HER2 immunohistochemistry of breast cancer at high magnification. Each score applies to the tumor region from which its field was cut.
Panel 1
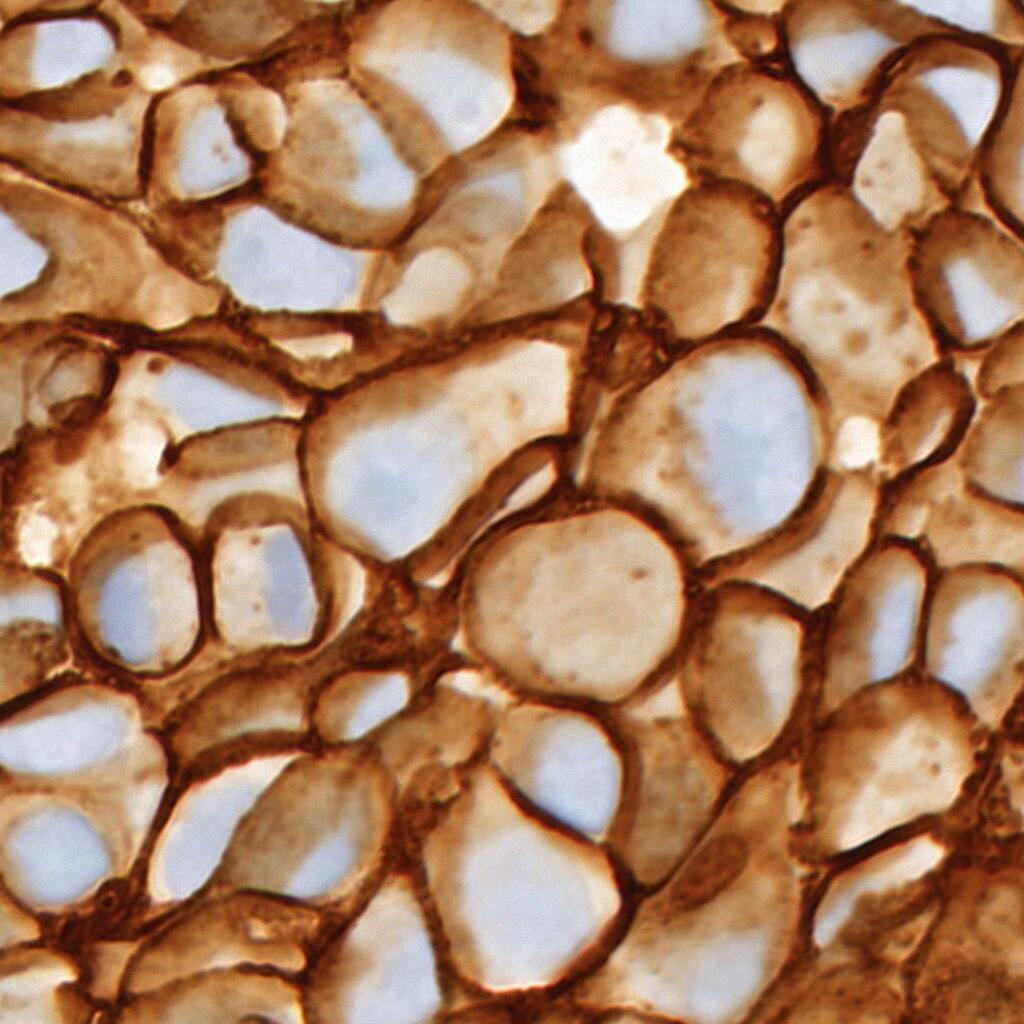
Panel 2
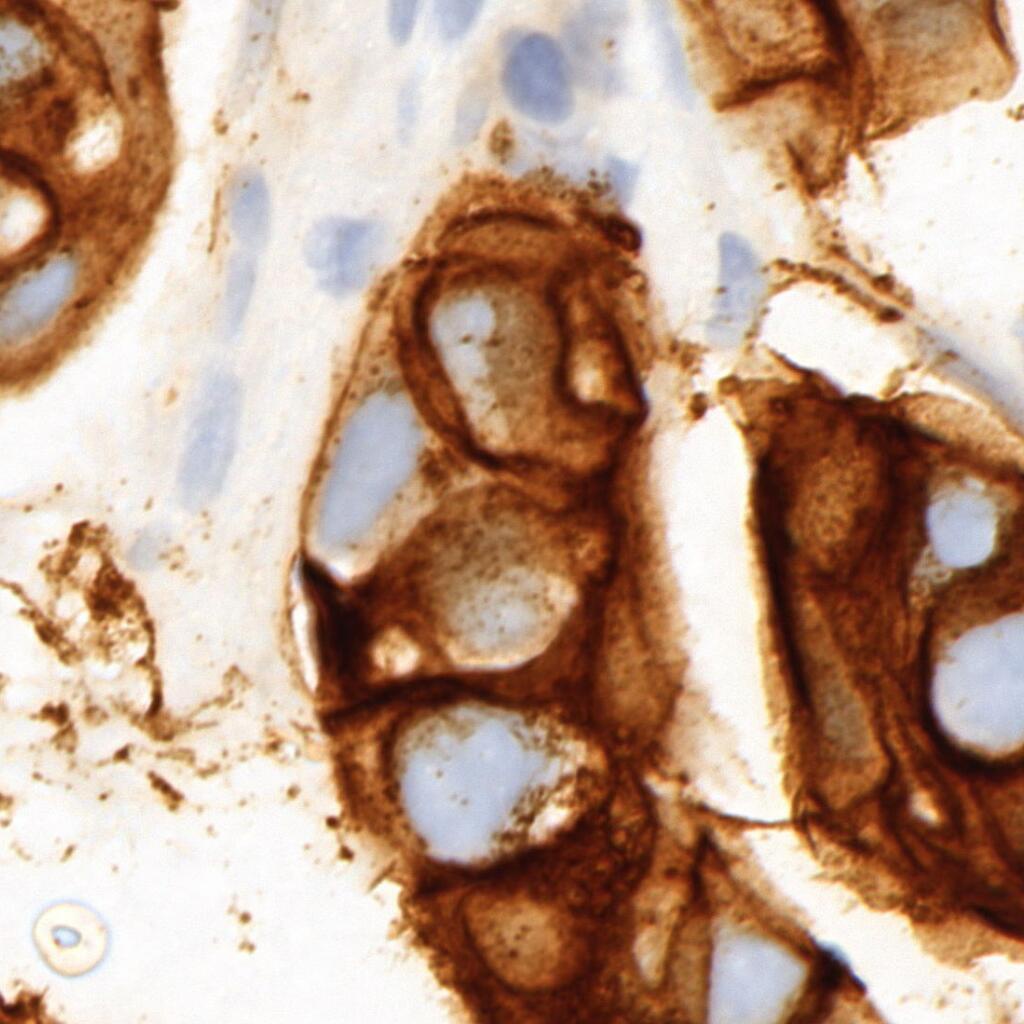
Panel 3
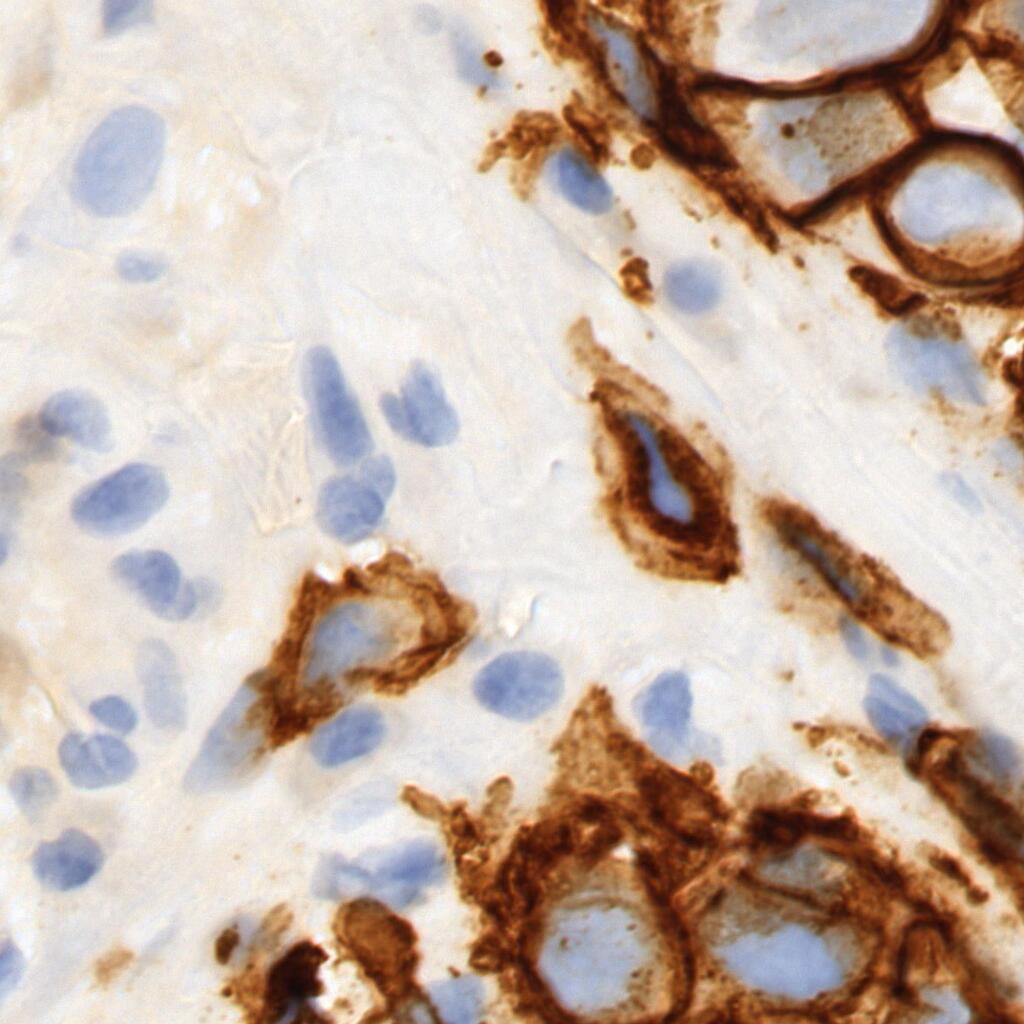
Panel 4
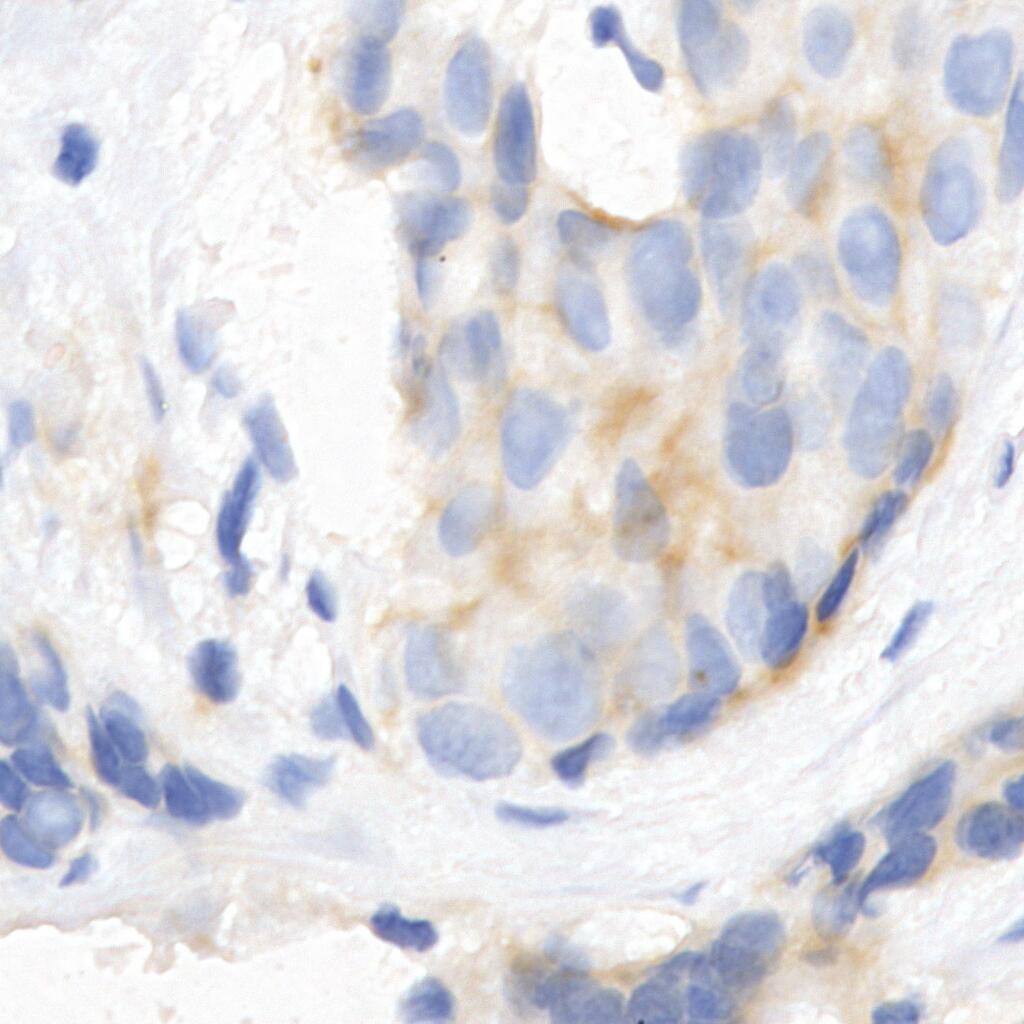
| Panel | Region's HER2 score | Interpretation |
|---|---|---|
| 1 | 3+ | positive |
| 2 | 3+ | positive |
| 3 | 3+ | positive |
| 4 | 1+ | negative |